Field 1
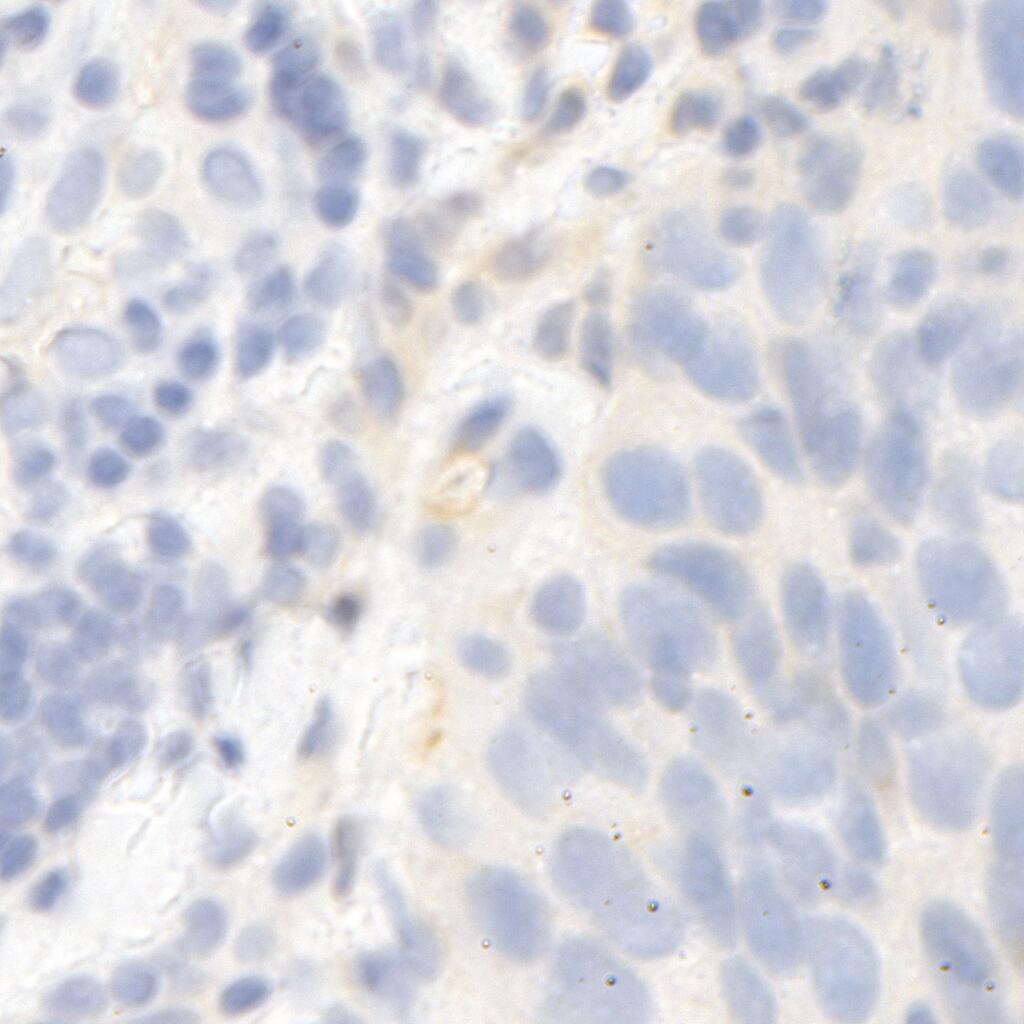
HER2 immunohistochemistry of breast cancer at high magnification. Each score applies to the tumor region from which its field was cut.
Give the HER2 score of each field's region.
The region is negative for HER2 by immunohistochemistry (score 0).
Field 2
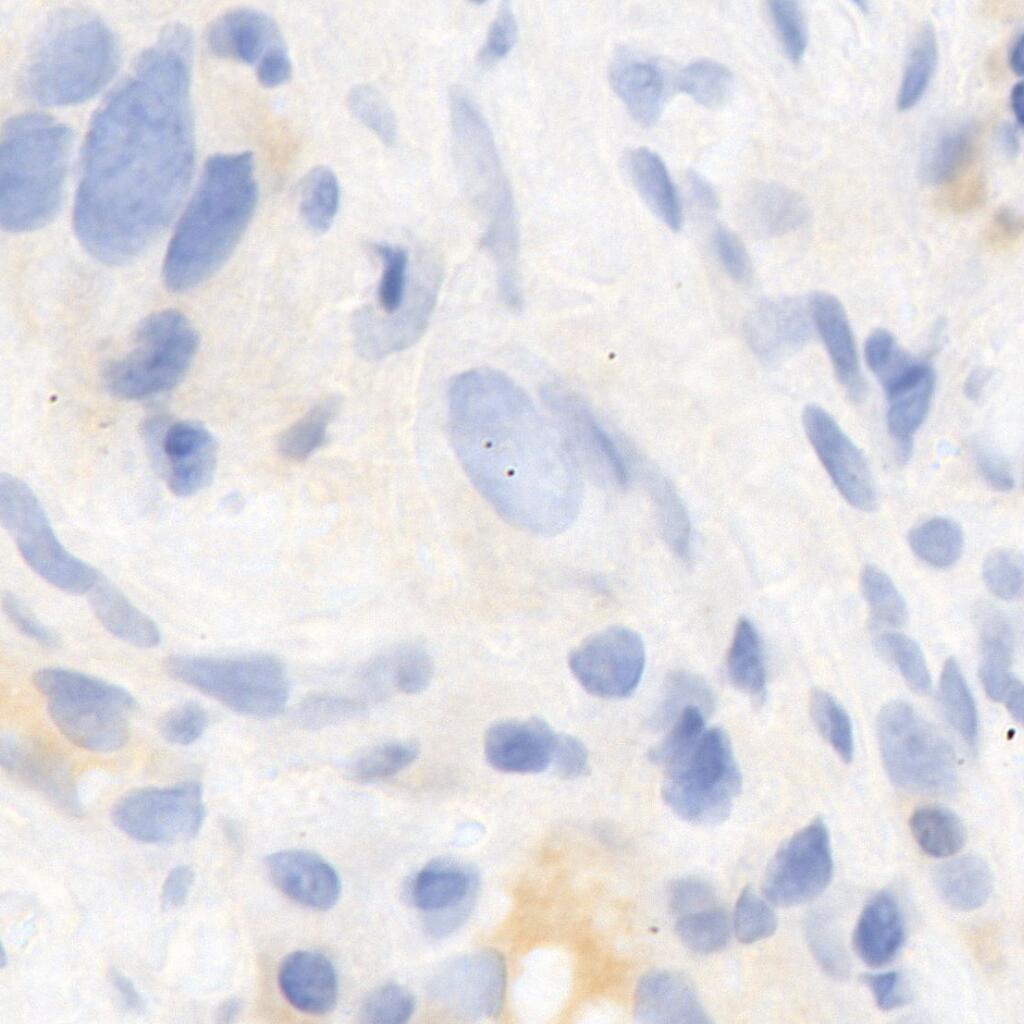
IHC score of the tumor region: 0 (negative).
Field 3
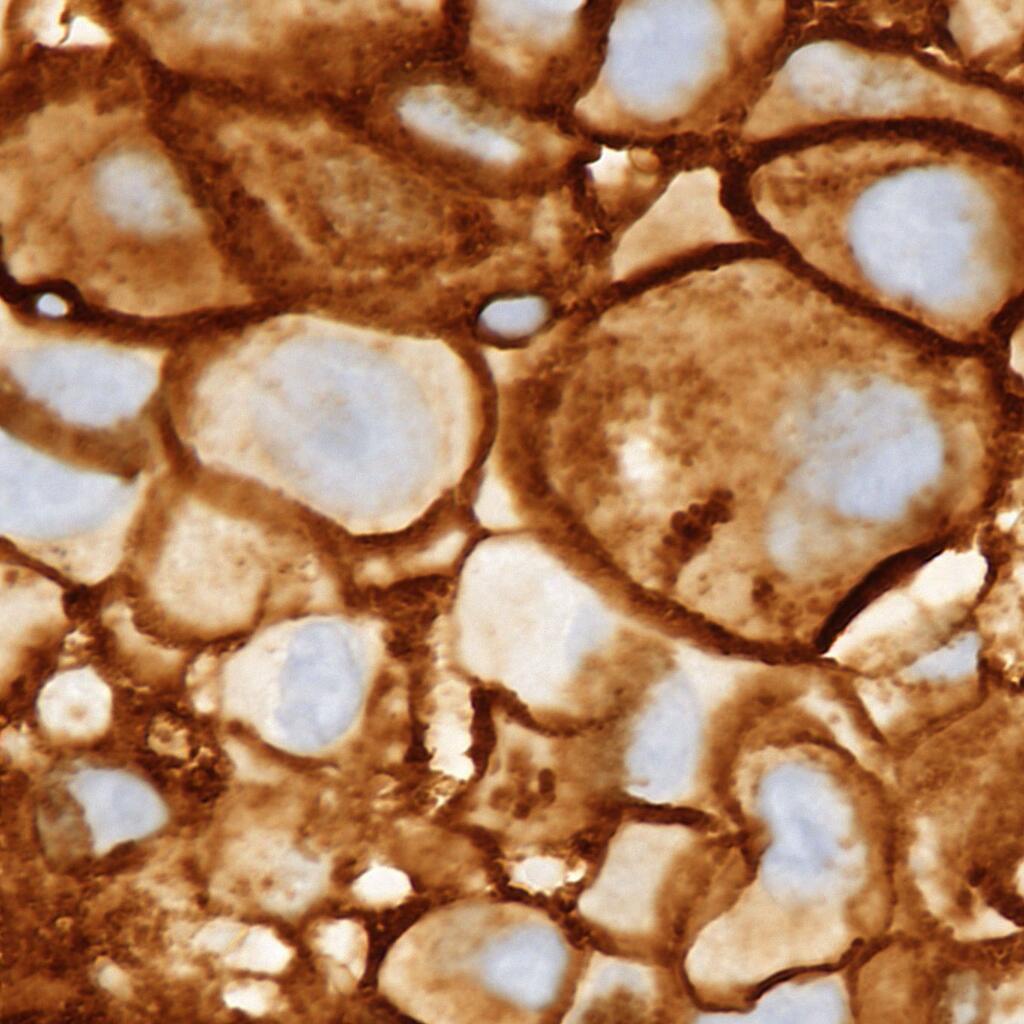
The region is positive for HER2 by immunohistochemistry (score 3+).